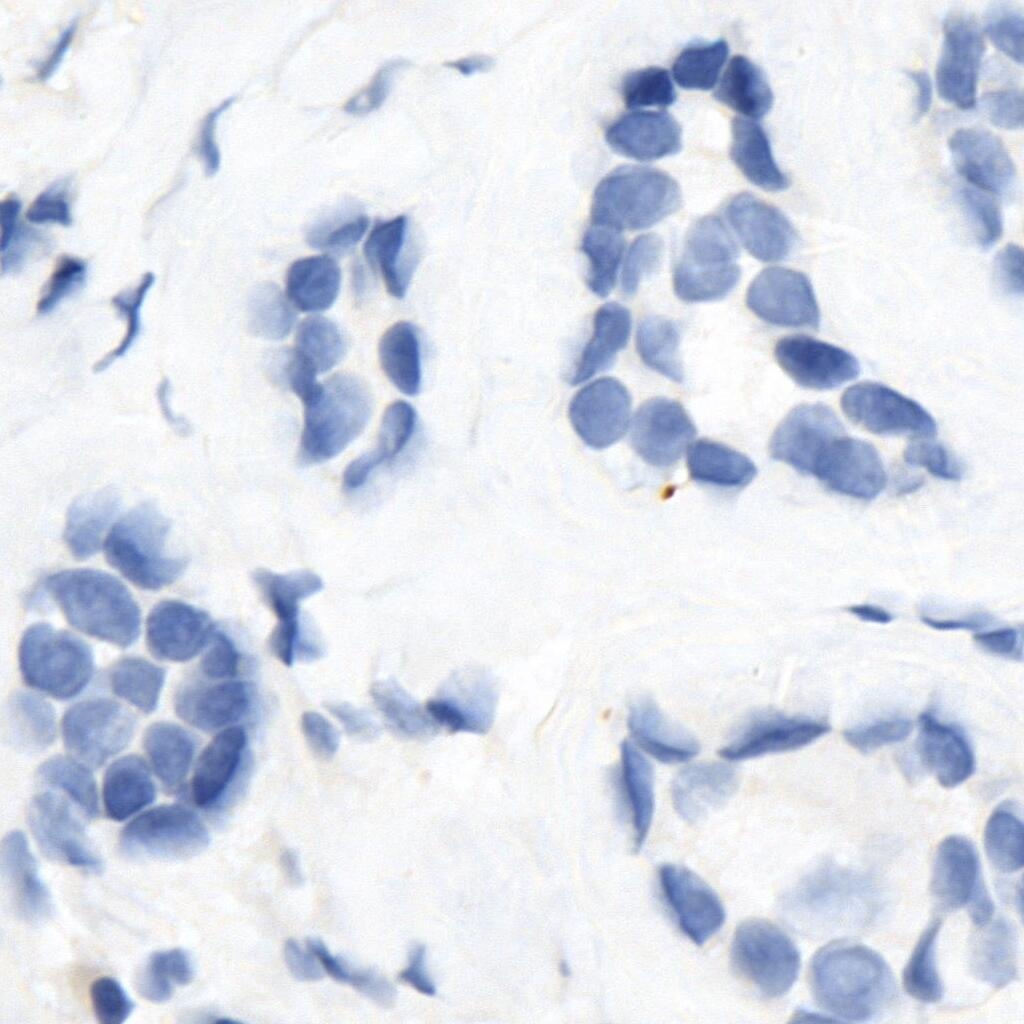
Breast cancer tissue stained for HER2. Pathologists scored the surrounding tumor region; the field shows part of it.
IHC score of the tumor region: 0
Interpretation: negative